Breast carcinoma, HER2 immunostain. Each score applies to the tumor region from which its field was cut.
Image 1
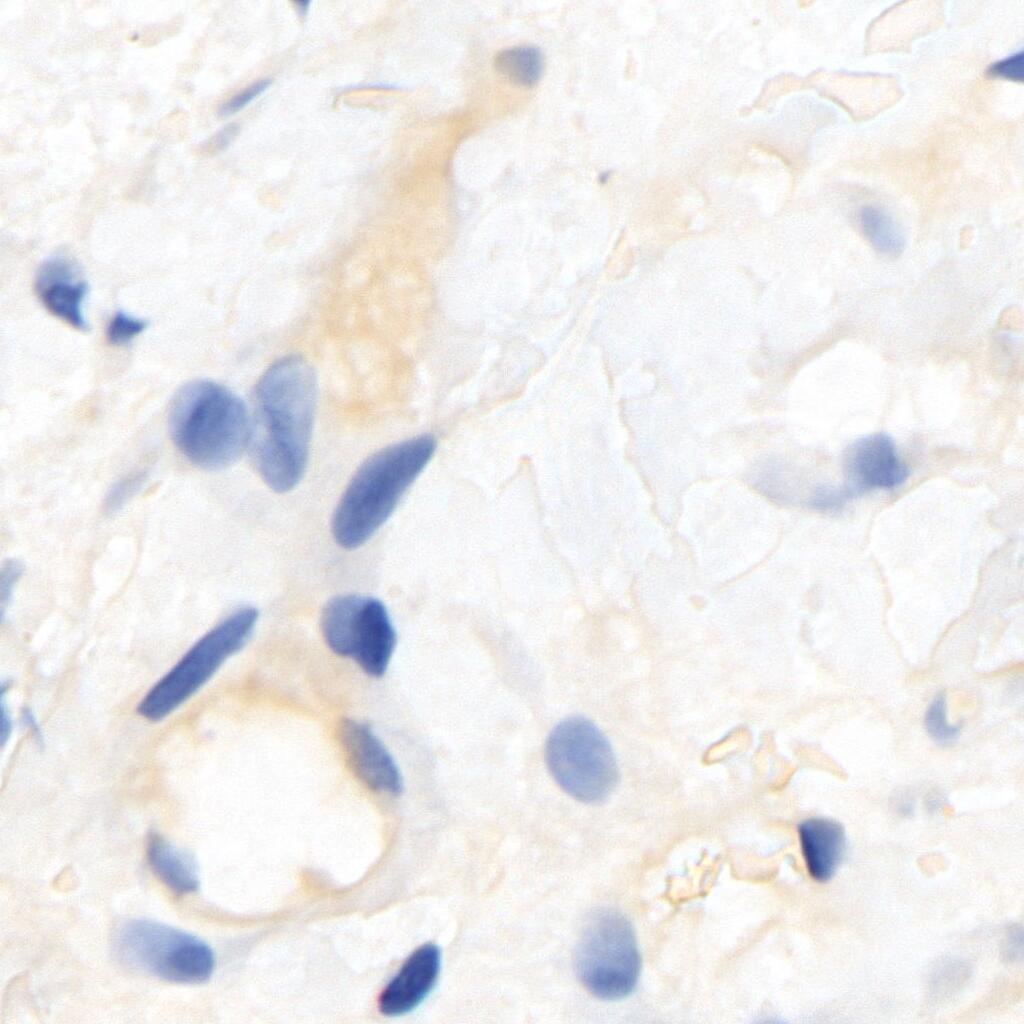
{"region_her2_ihc_score": "0", "interpretation": "negative"}
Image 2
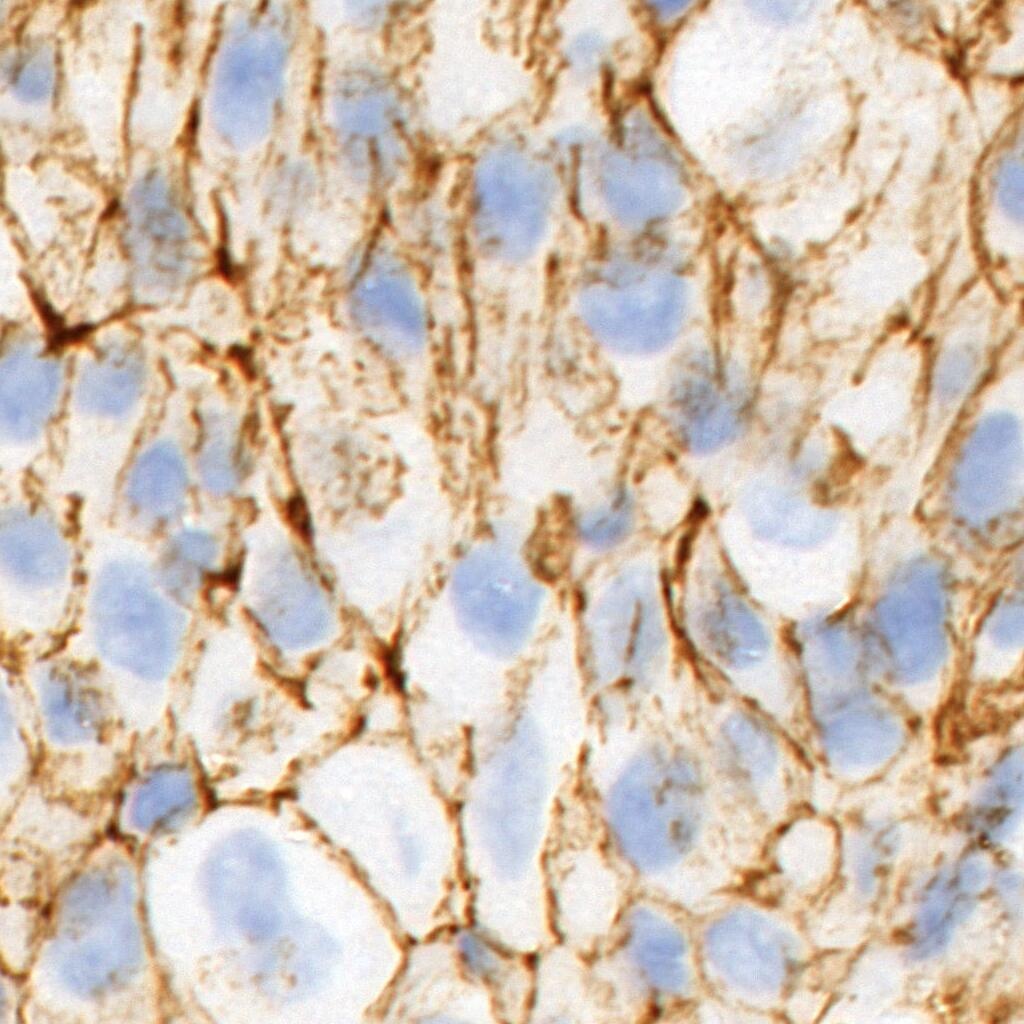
{"region_her2_score": "2+", "interpretation": "equivocal"}
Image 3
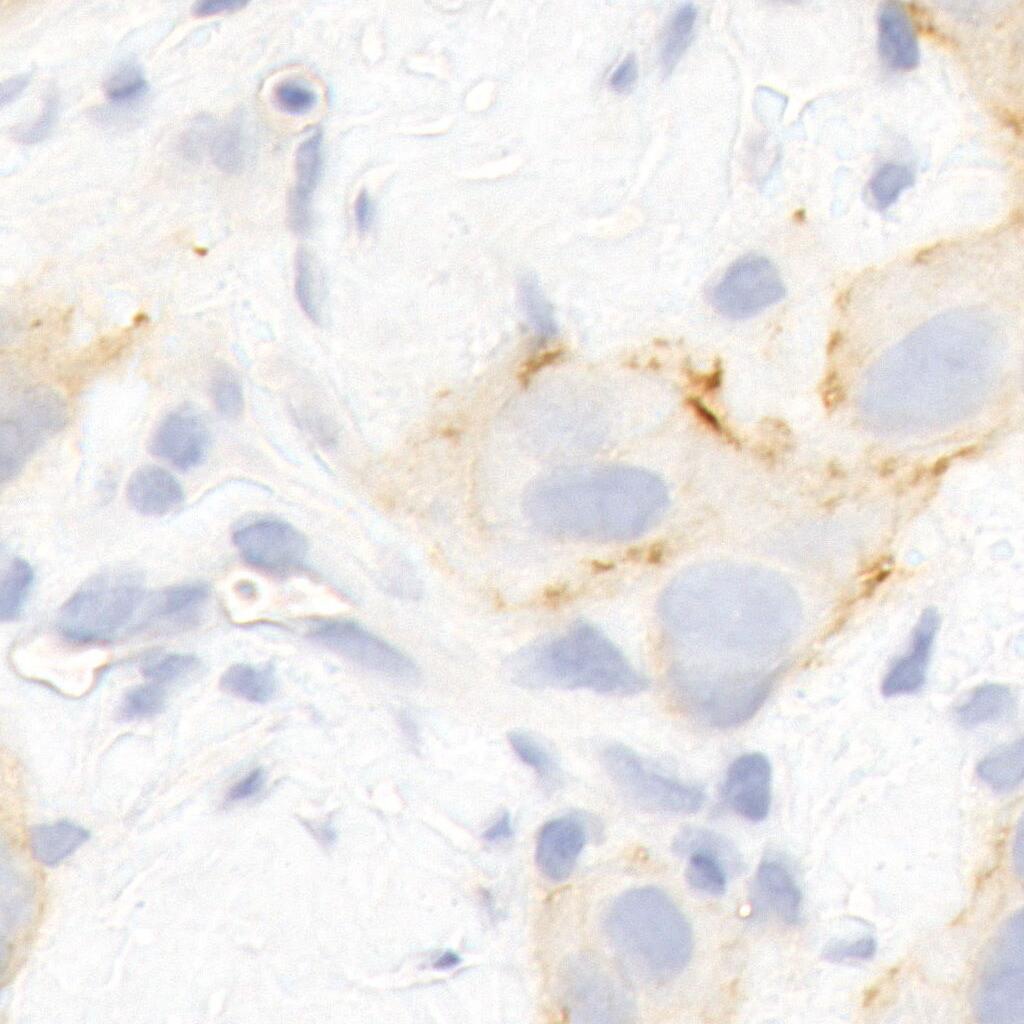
{"region_her2_ihc_score": "1+", "interpretation": "negative"}
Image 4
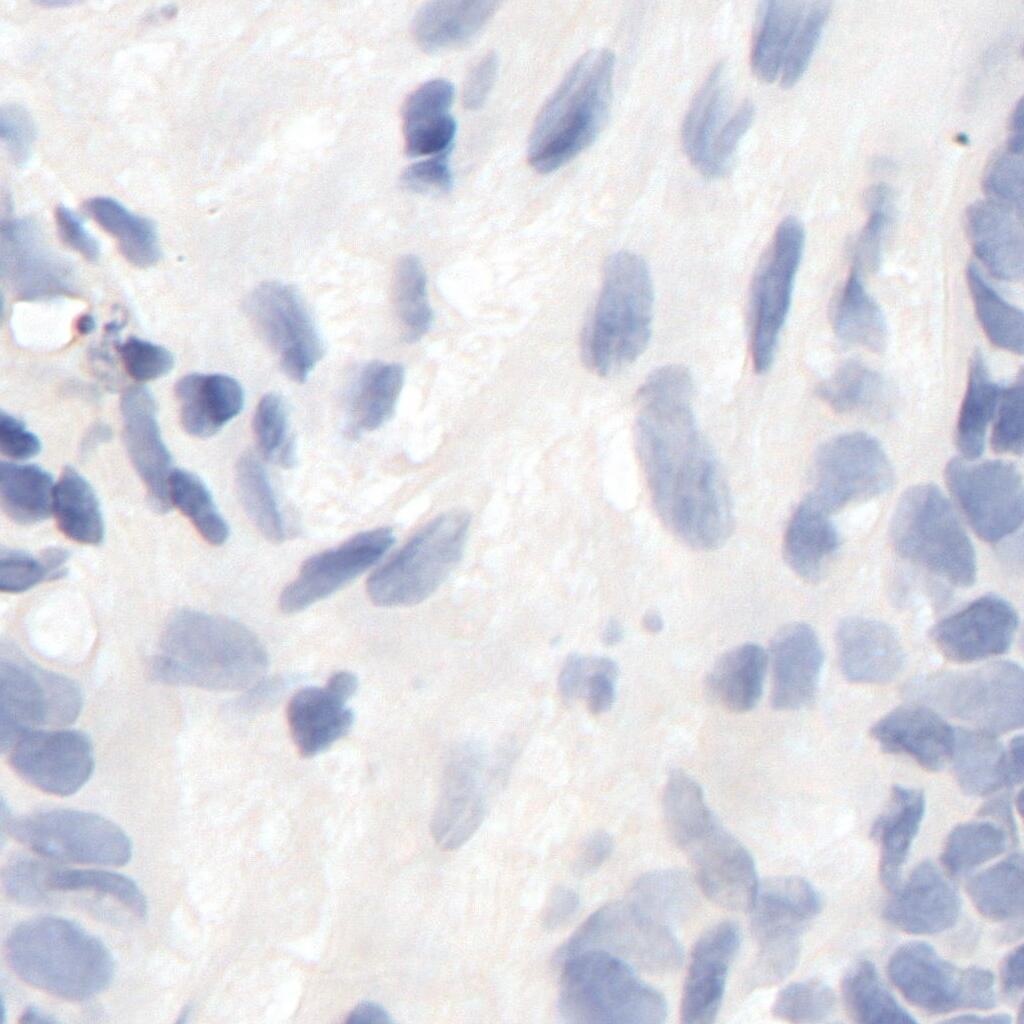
{"region_her2_score": "0", "interpretation": "negative"}